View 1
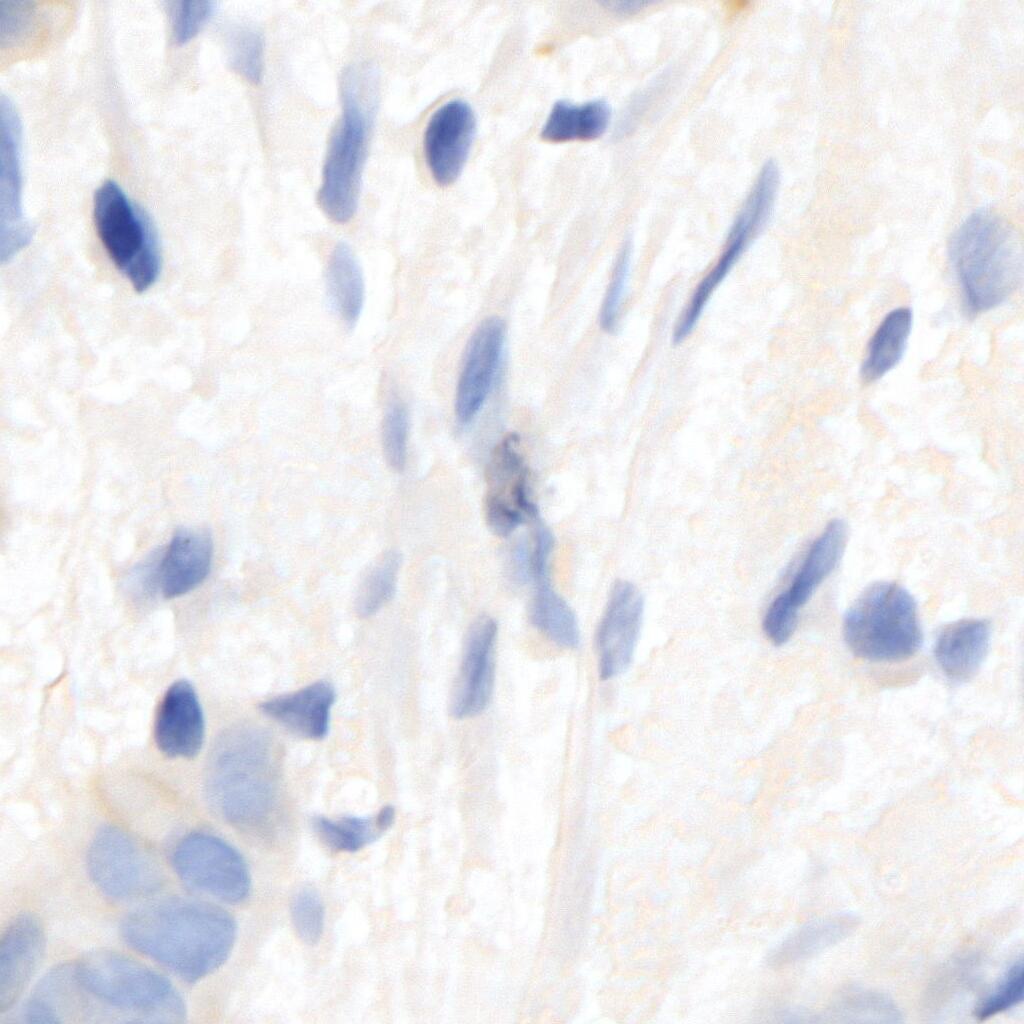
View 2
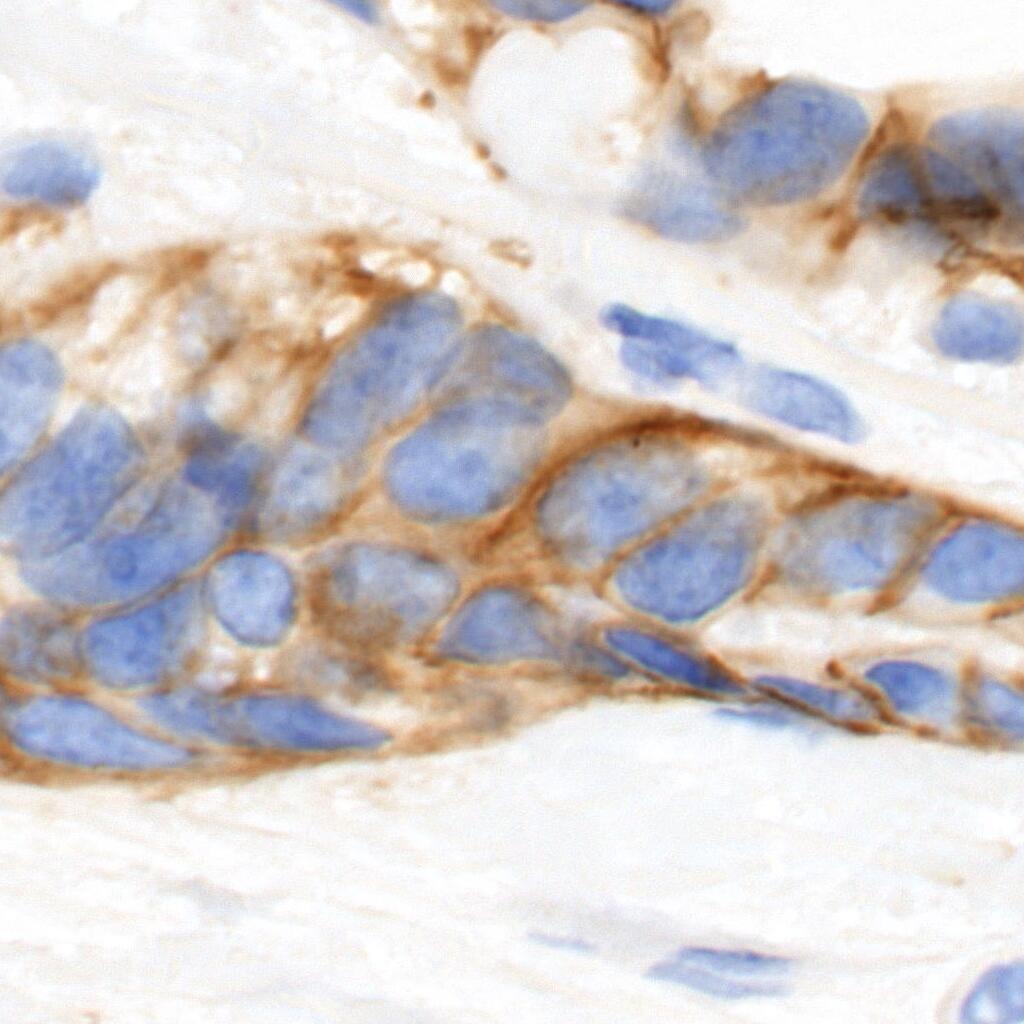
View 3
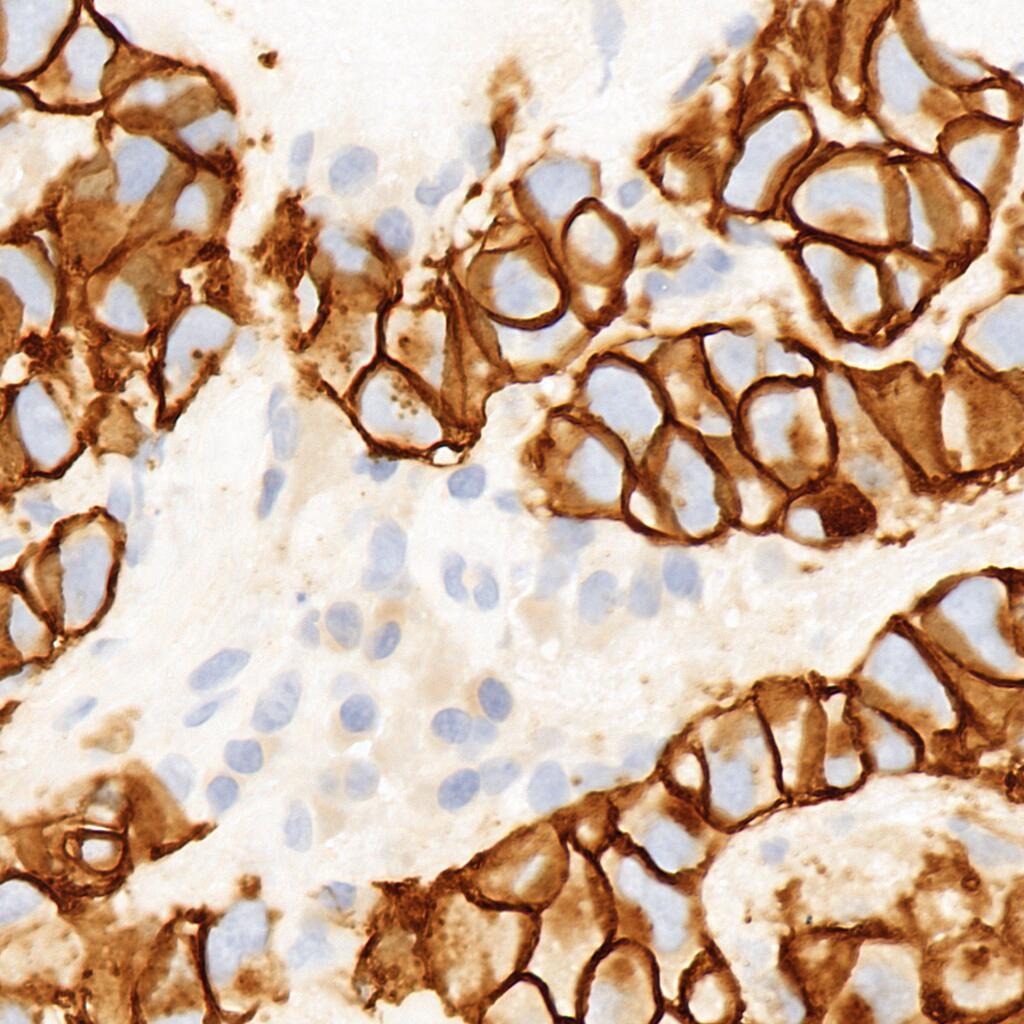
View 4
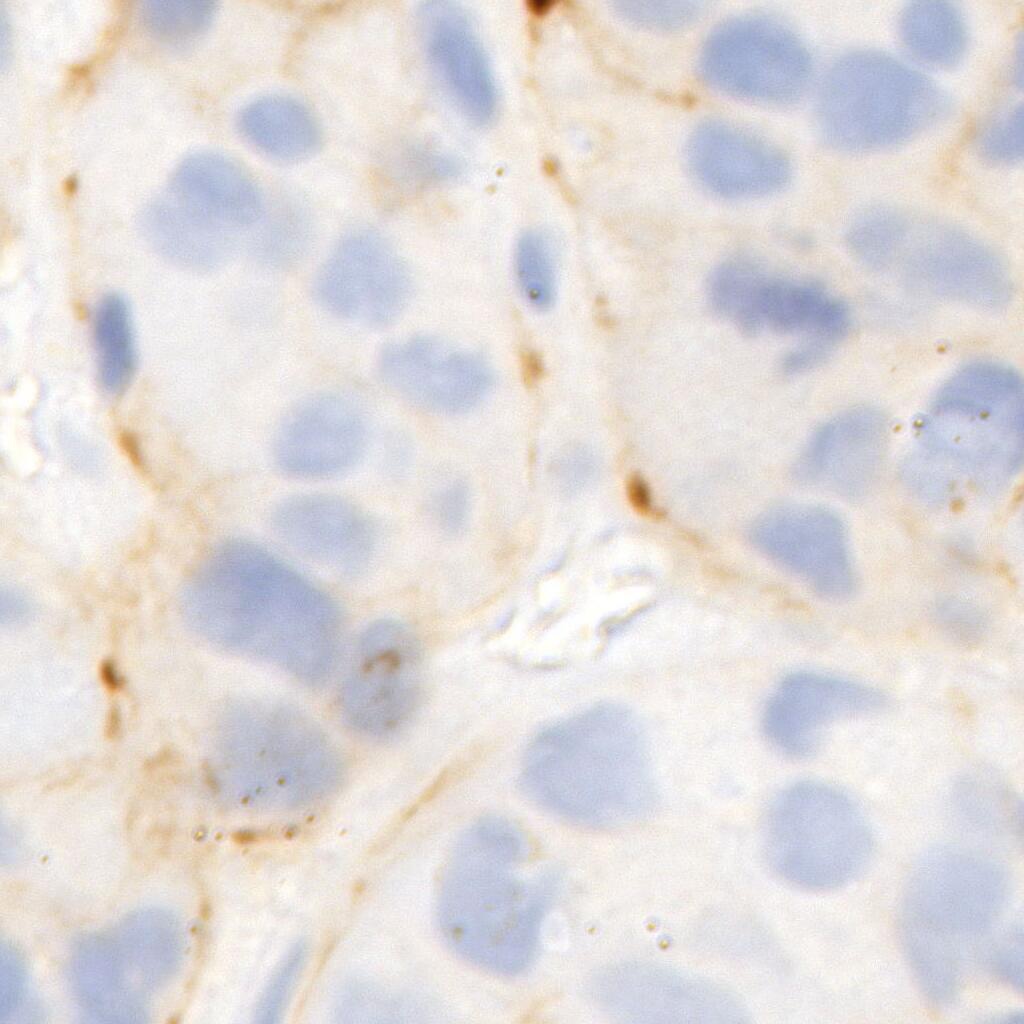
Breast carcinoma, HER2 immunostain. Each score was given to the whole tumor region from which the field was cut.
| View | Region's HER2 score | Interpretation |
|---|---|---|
| 1 | 1+ | negative |
| 2 | 2+ | equivocal |
| 3 | 3+ | positive |
| 4 | 1+ | negative |